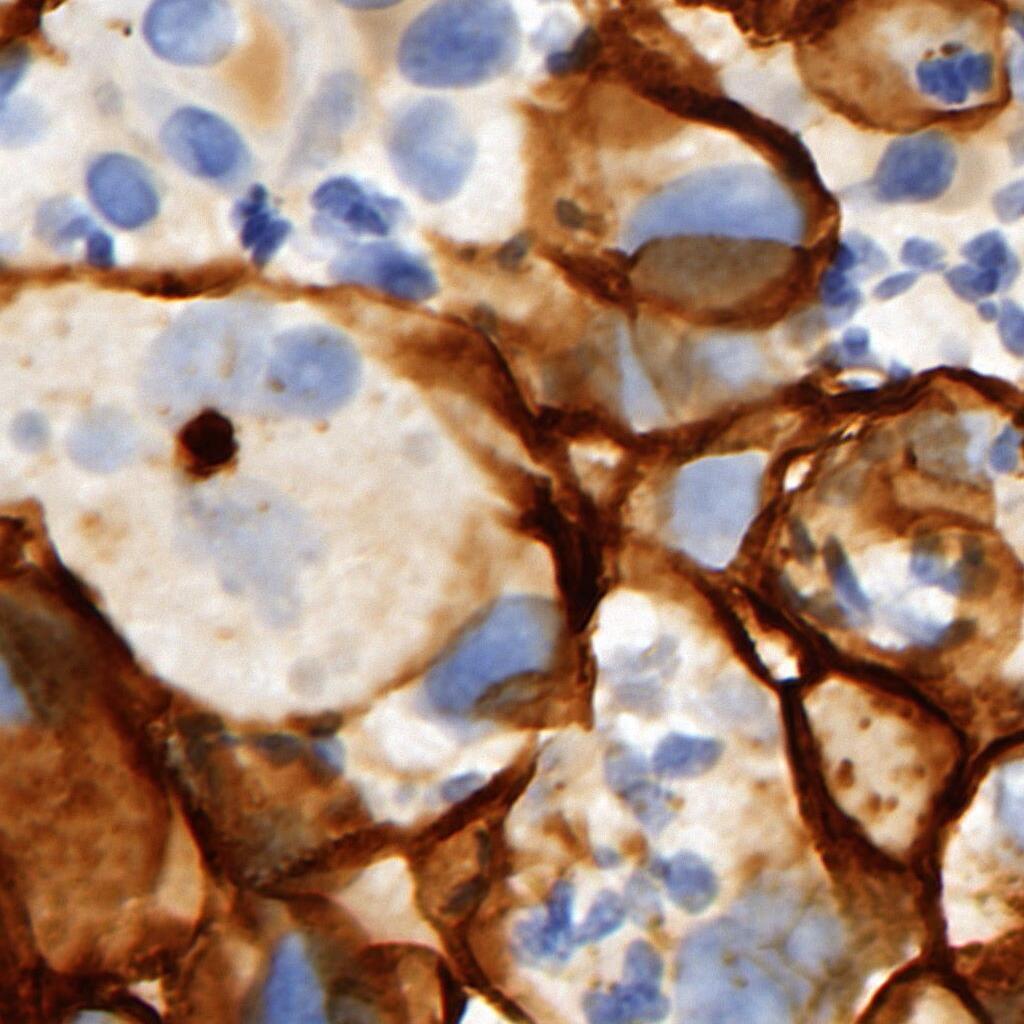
HER2 immunohistochemistry of breast cancer at high magnification.
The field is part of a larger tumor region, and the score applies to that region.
IHC score of the tumor region: 3+
Interpretation: positive